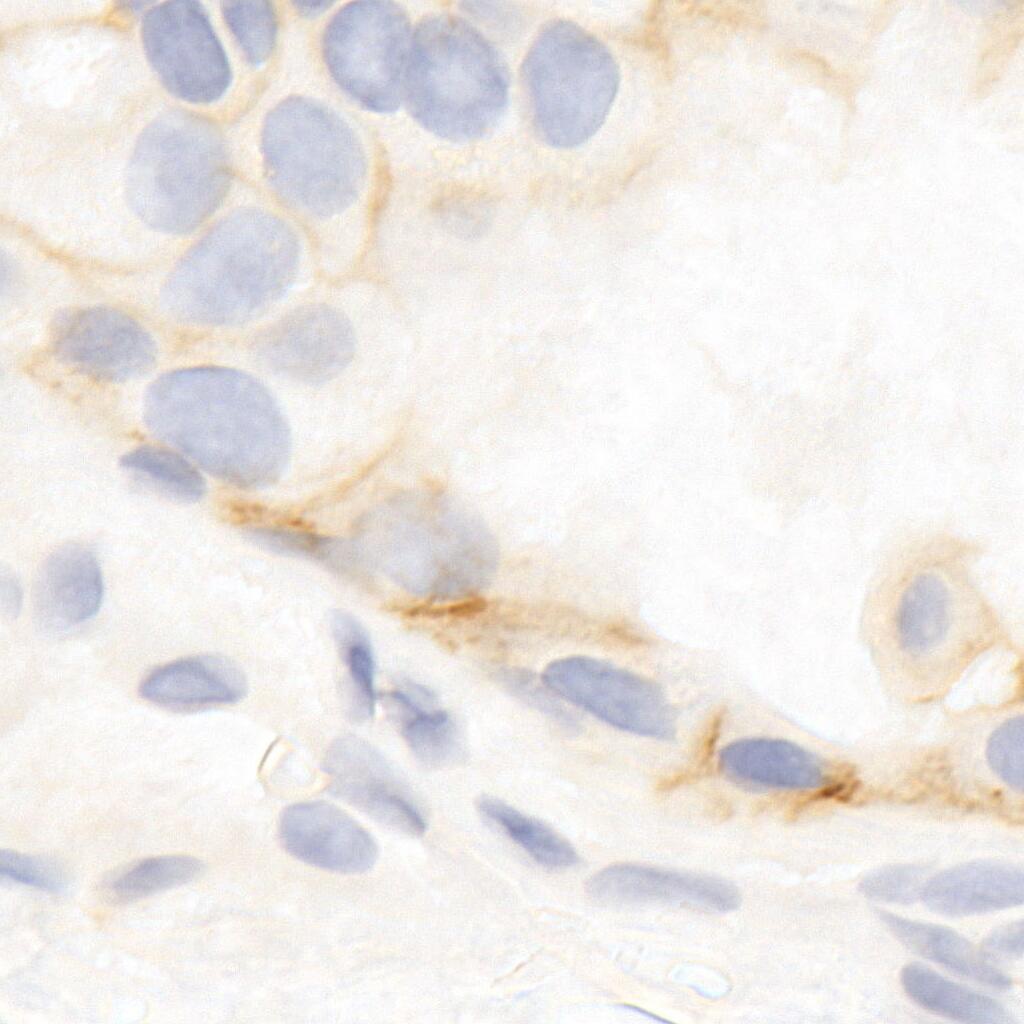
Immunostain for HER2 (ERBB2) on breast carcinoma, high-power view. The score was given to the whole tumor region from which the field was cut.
HER2 score of the region: 1+
Interpretation: negative